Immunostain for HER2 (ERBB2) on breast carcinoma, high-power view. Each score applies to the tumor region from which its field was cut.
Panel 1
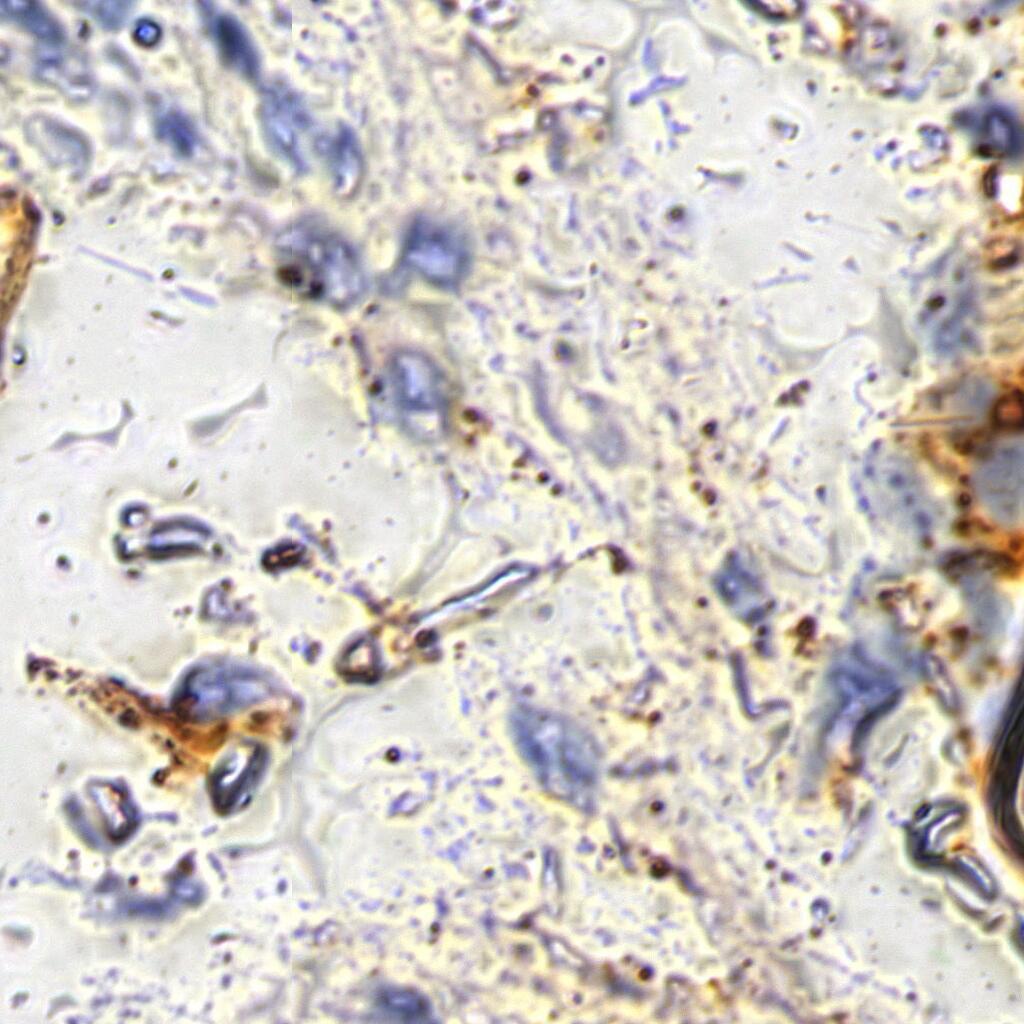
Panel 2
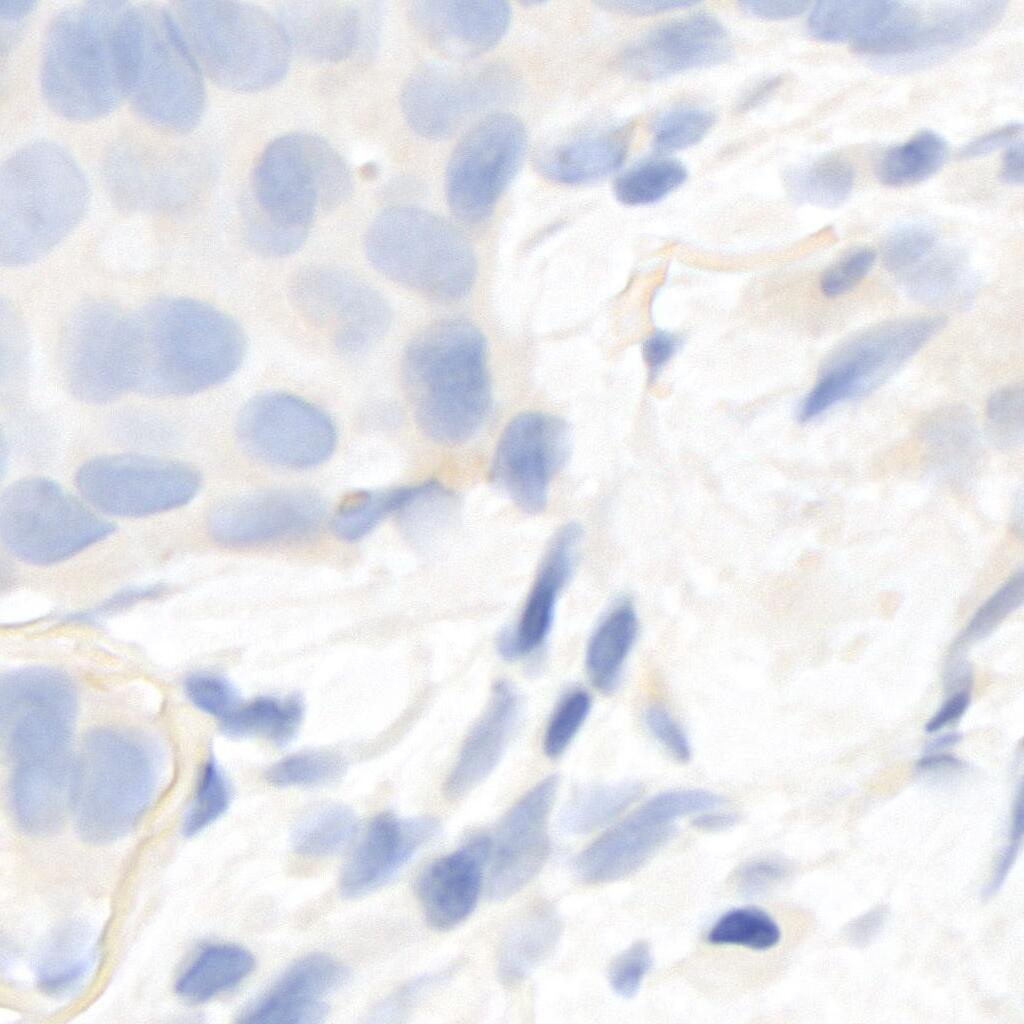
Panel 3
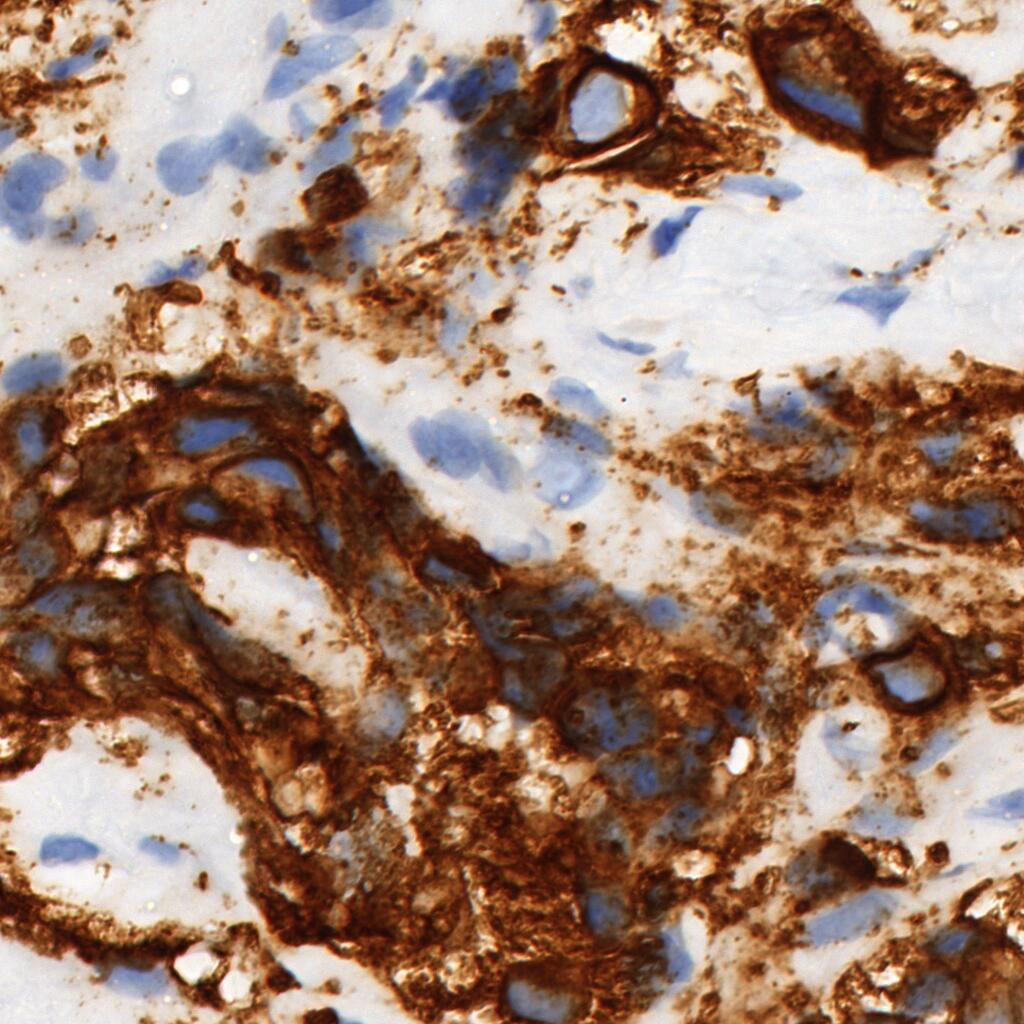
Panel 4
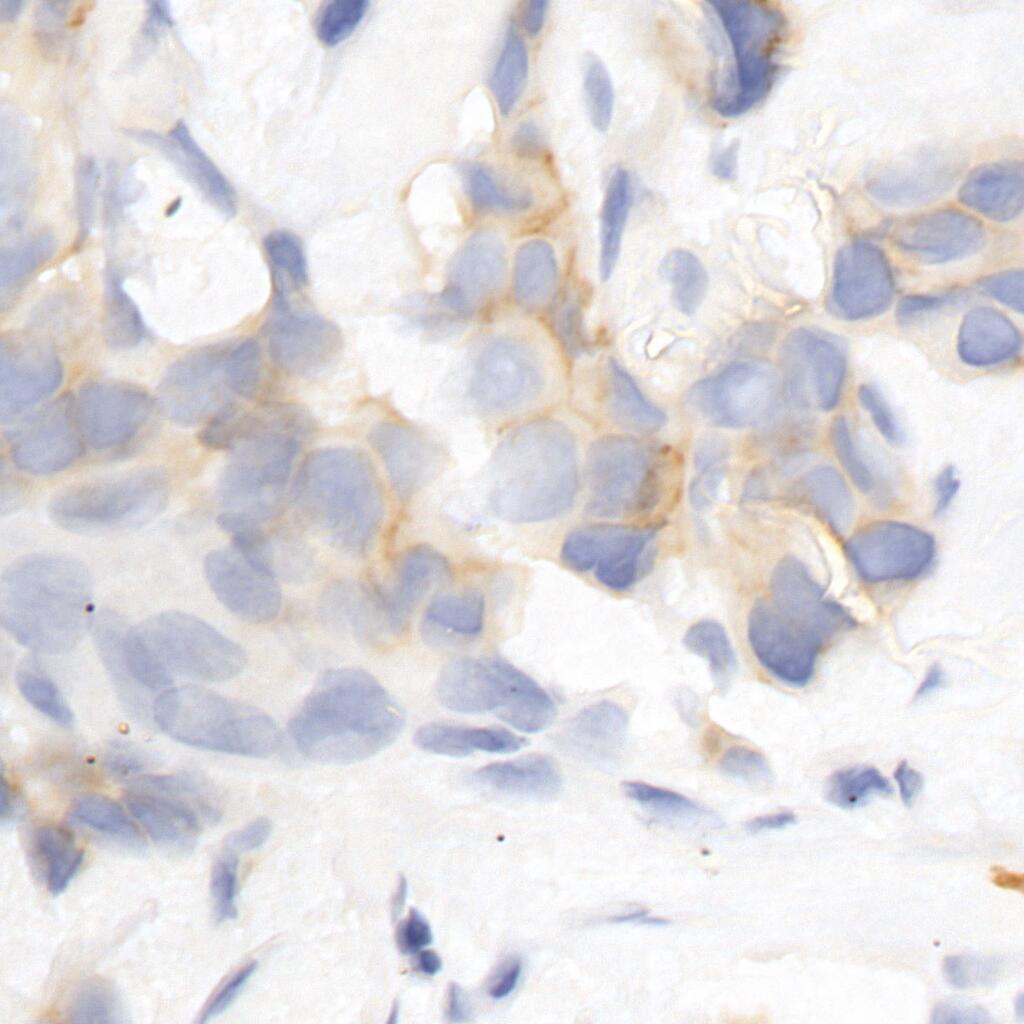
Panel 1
{"region_her2_score": "1+", "interpretation": "negative"}
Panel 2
{"region_her2_ihc_score": "0", "interpretation": "negative"}
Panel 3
{"region_her2_ihc_score": "3+", "interpretation": "positive"}
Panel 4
{"region_her2_score": "1+", "interpretation": "negative"}